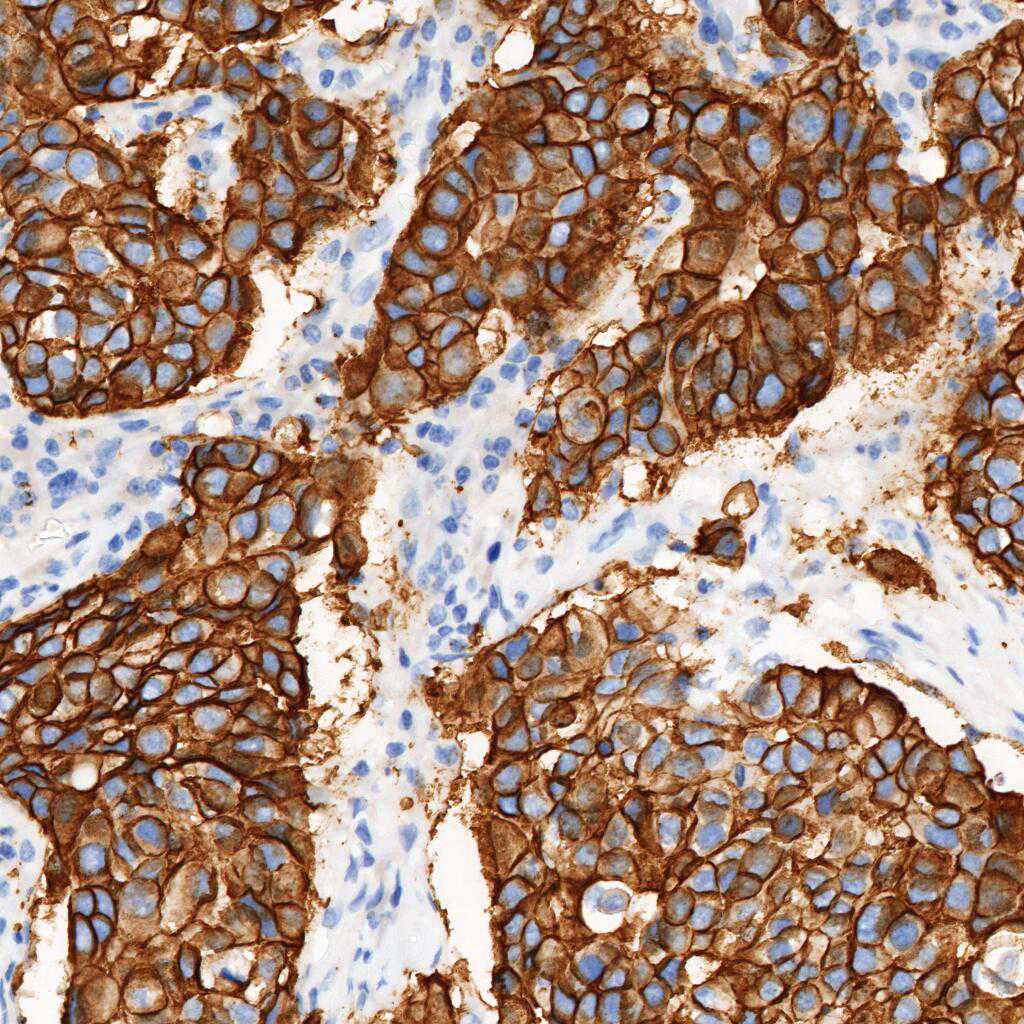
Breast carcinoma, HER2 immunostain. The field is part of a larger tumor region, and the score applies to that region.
HER2 score of the region: 3+ (positive). One field does not decide a patient's score, which is read over all tumor cells in the specimen.